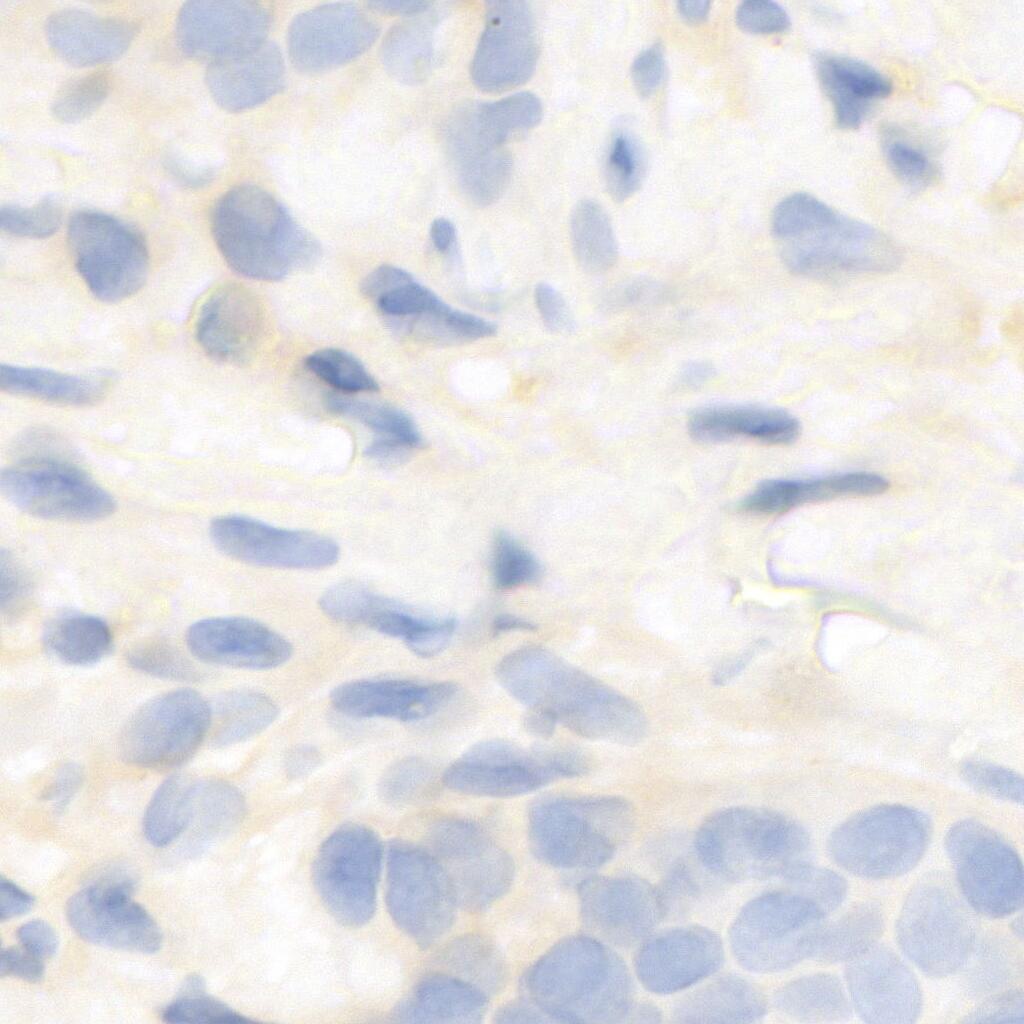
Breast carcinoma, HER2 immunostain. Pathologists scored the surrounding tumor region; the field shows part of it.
IHC score of the tumor region: 0
Interpretation: negative